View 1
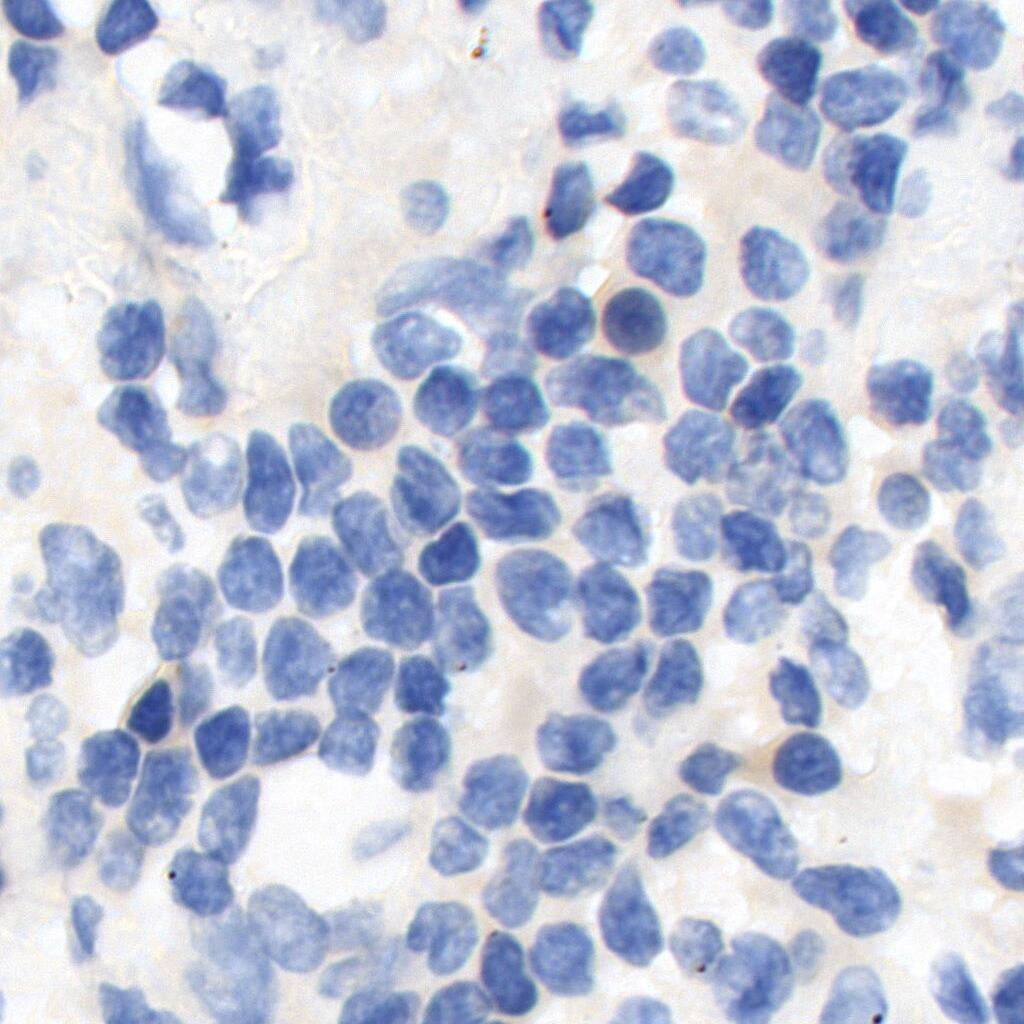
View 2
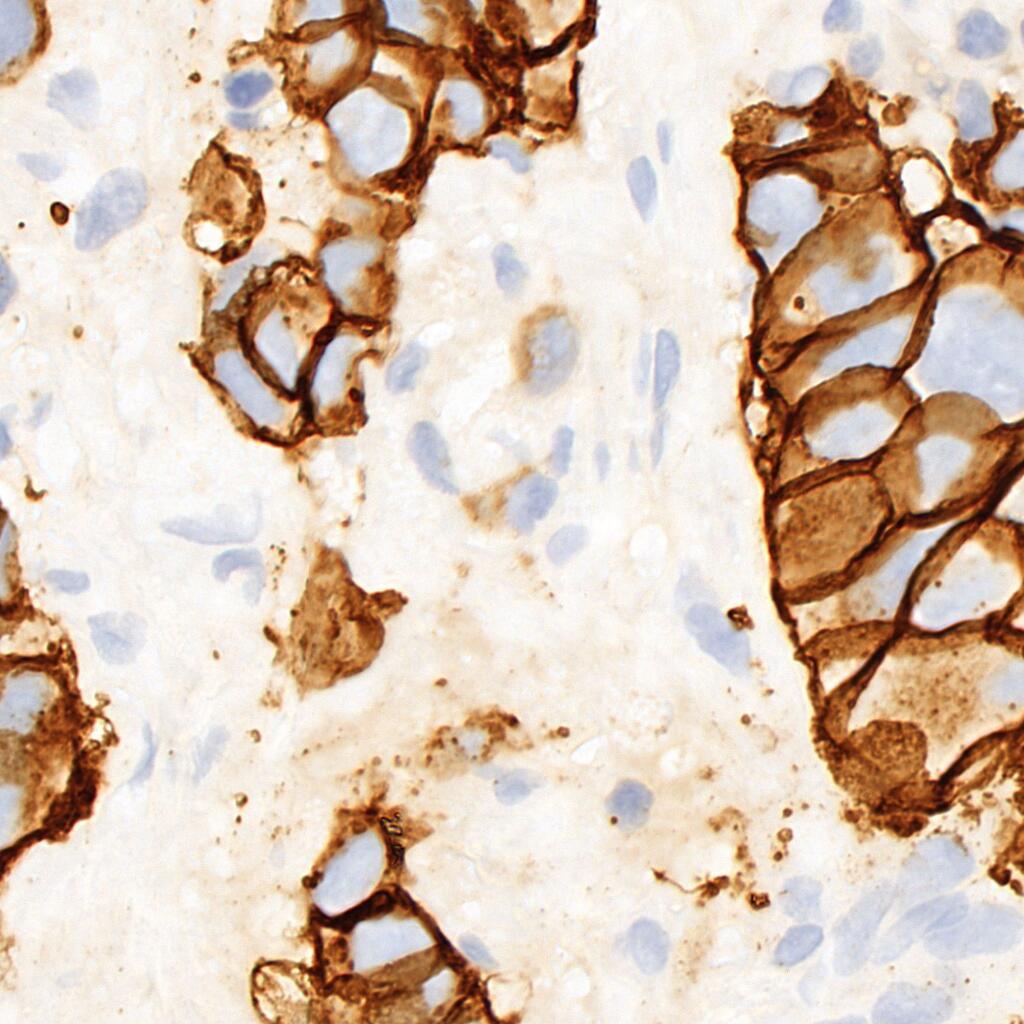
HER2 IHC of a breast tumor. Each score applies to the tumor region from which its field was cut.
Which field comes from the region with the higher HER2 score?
The region of View 2 (3+) scores higher than the region of View 1 (0).
View 1: negative.
View 2: positive.